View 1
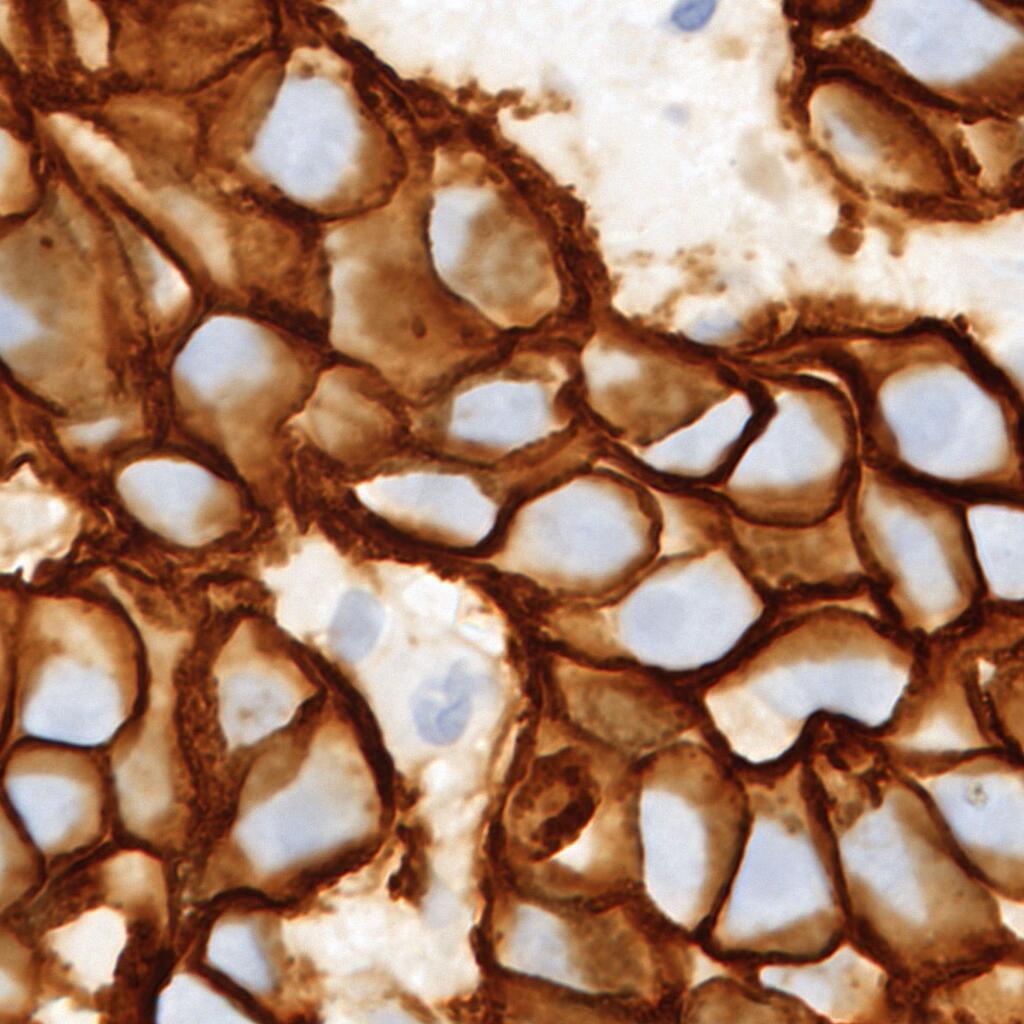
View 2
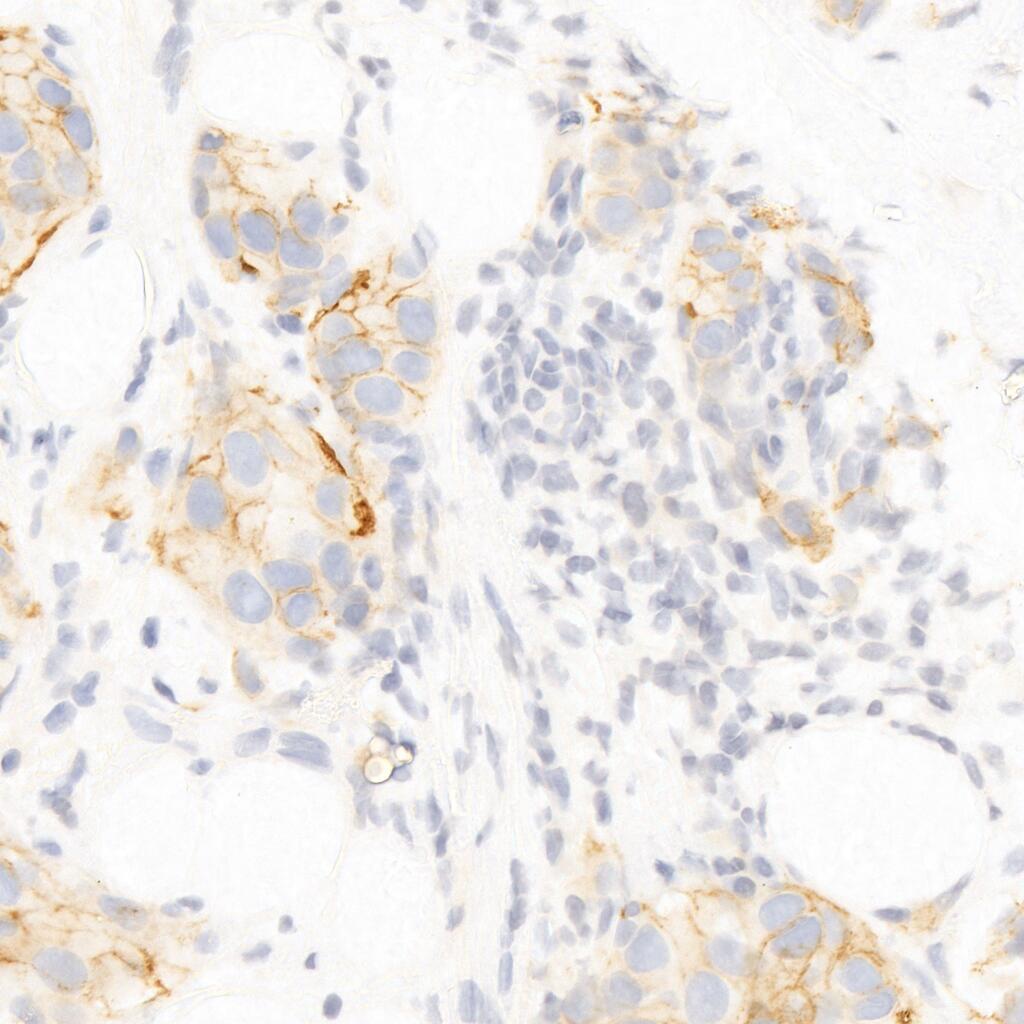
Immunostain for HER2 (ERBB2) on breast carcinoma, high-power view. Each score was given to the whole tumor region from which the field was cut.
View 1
The region scores 3+, a score defined as intense, complete circumferential membrane staining in over 10% of tumor cells. The result is positive.
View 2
Region's HER2 IHC score: 1+, negative.